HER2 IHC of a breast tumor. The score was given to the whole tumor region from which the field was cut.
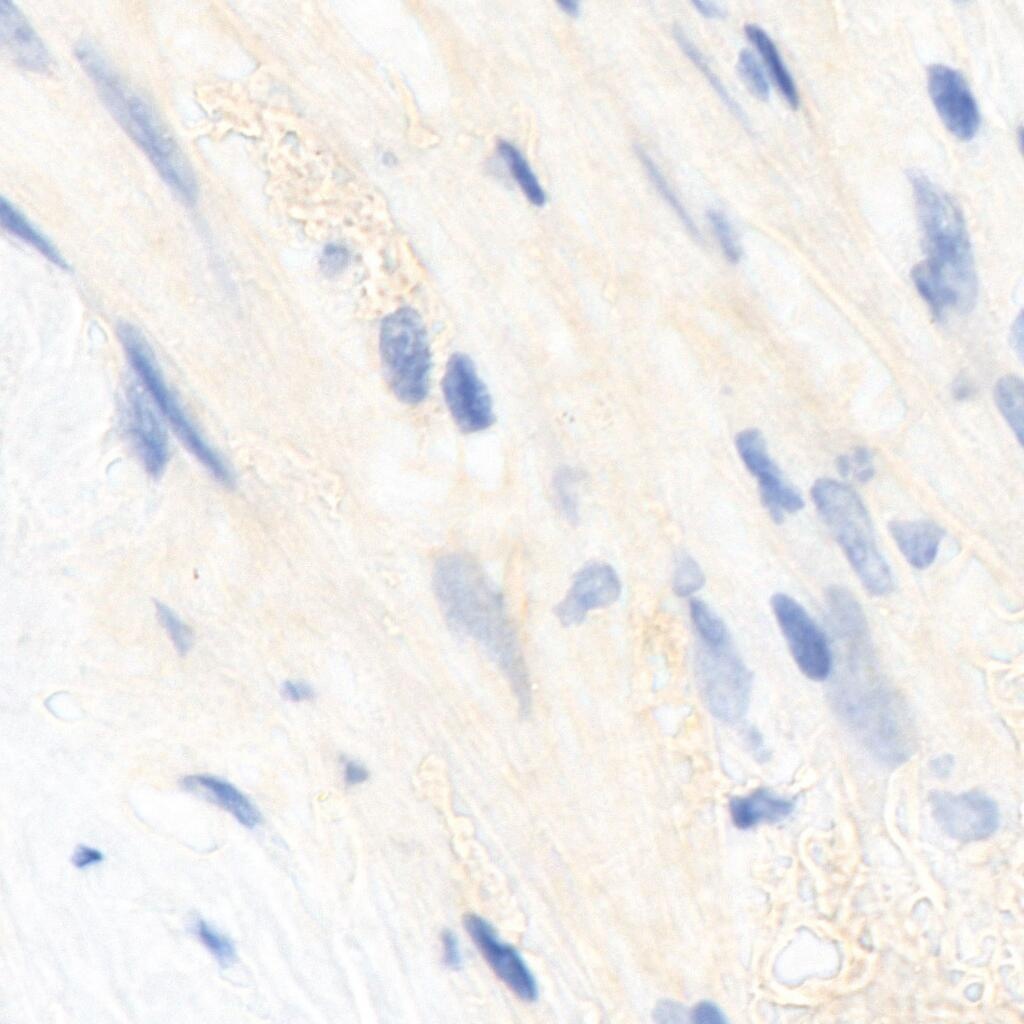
Region's HER2 IHC score: 0
Interpretation: negative